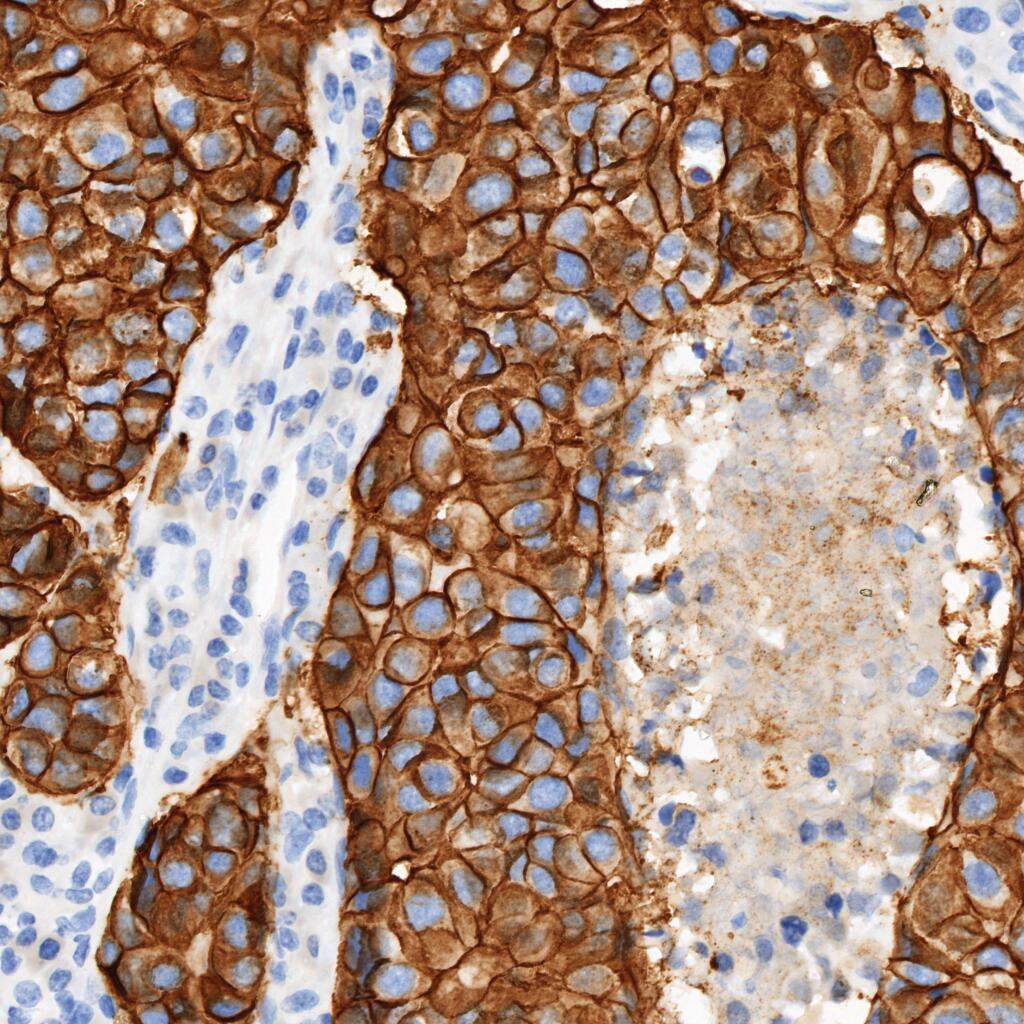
HER2 IHC of a breast tumor.
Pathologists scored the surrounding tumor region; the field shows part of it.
Region's HER2 IHC score: 3+
Interpretation: positive